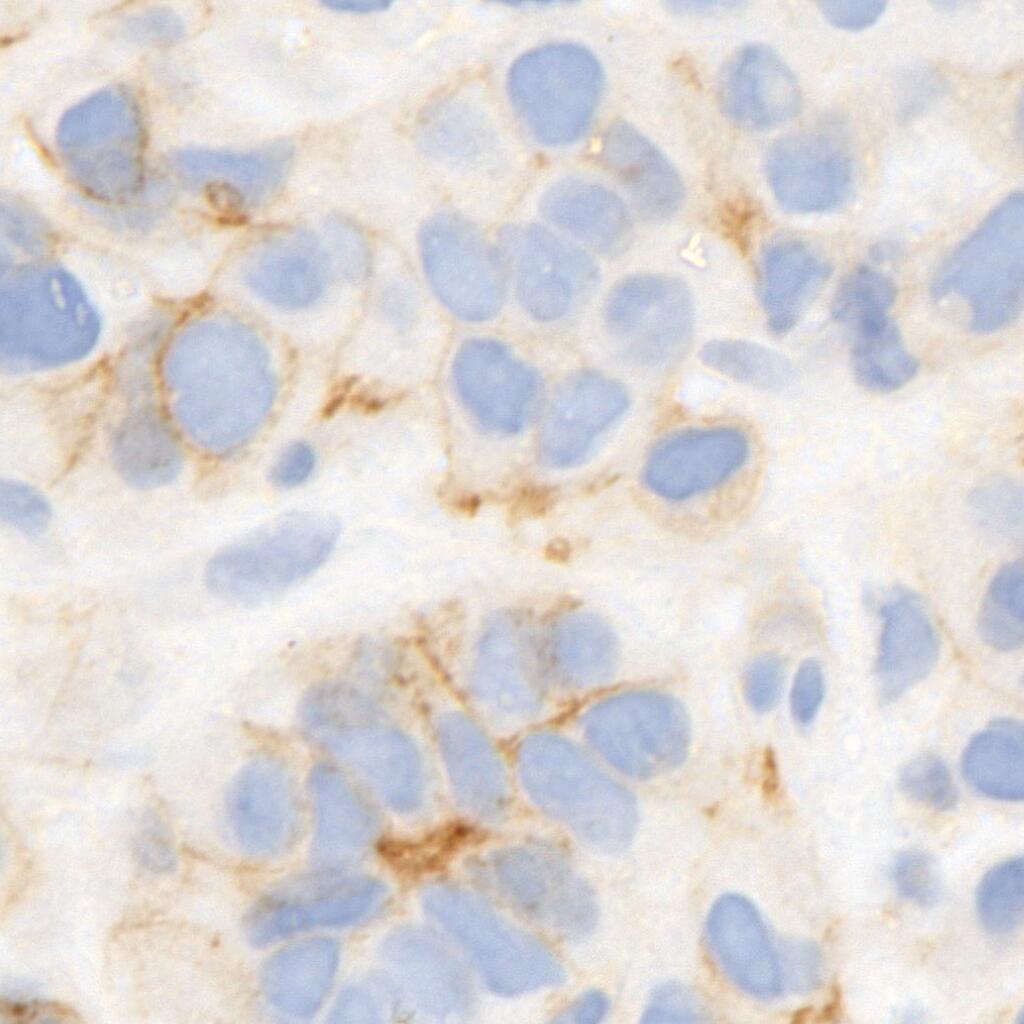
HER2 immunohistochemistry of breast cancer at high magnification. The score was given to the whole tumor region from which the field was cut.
Region's HER2 IHC score: 1+
Interpretation: negative